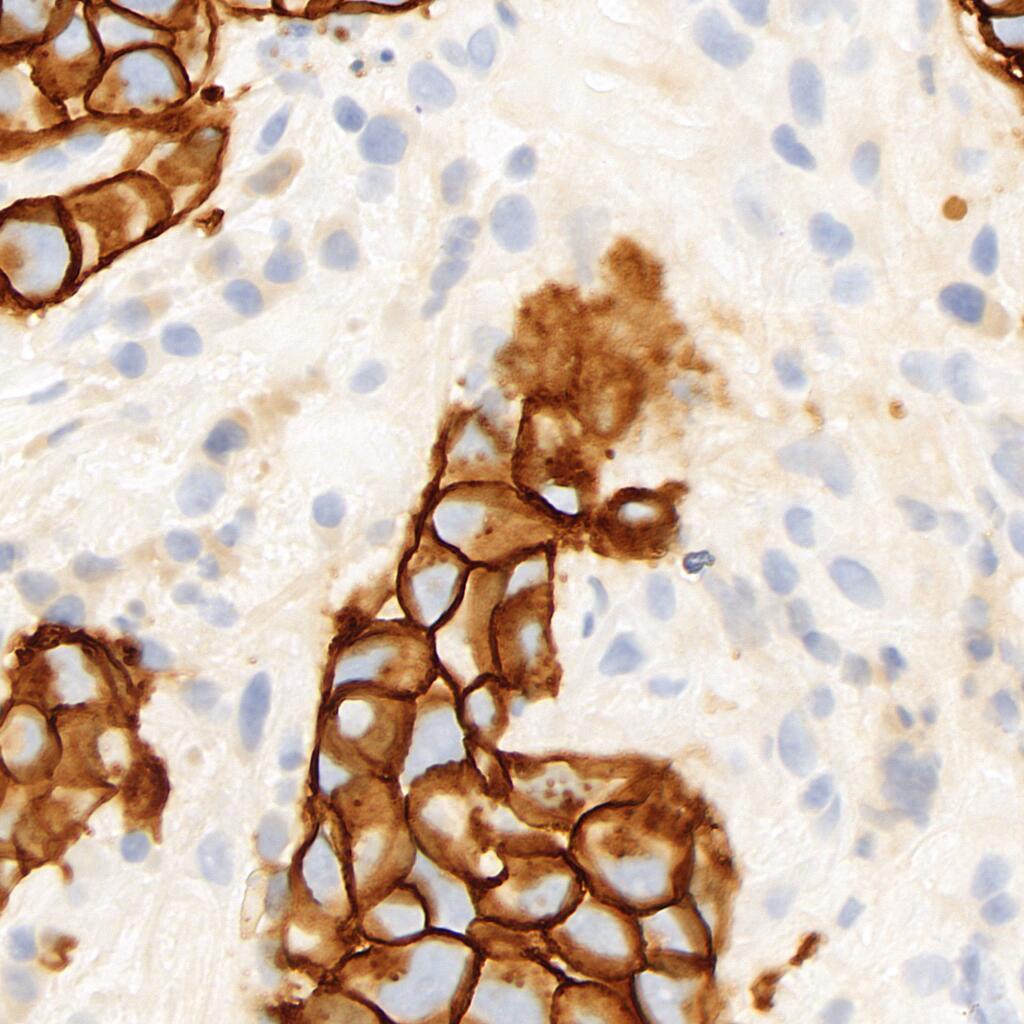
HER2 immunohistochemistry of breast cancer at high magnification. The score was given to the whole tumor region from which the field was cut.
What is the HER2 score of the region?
The region is positive for HER2 by immunohistochemistry (score 3+).